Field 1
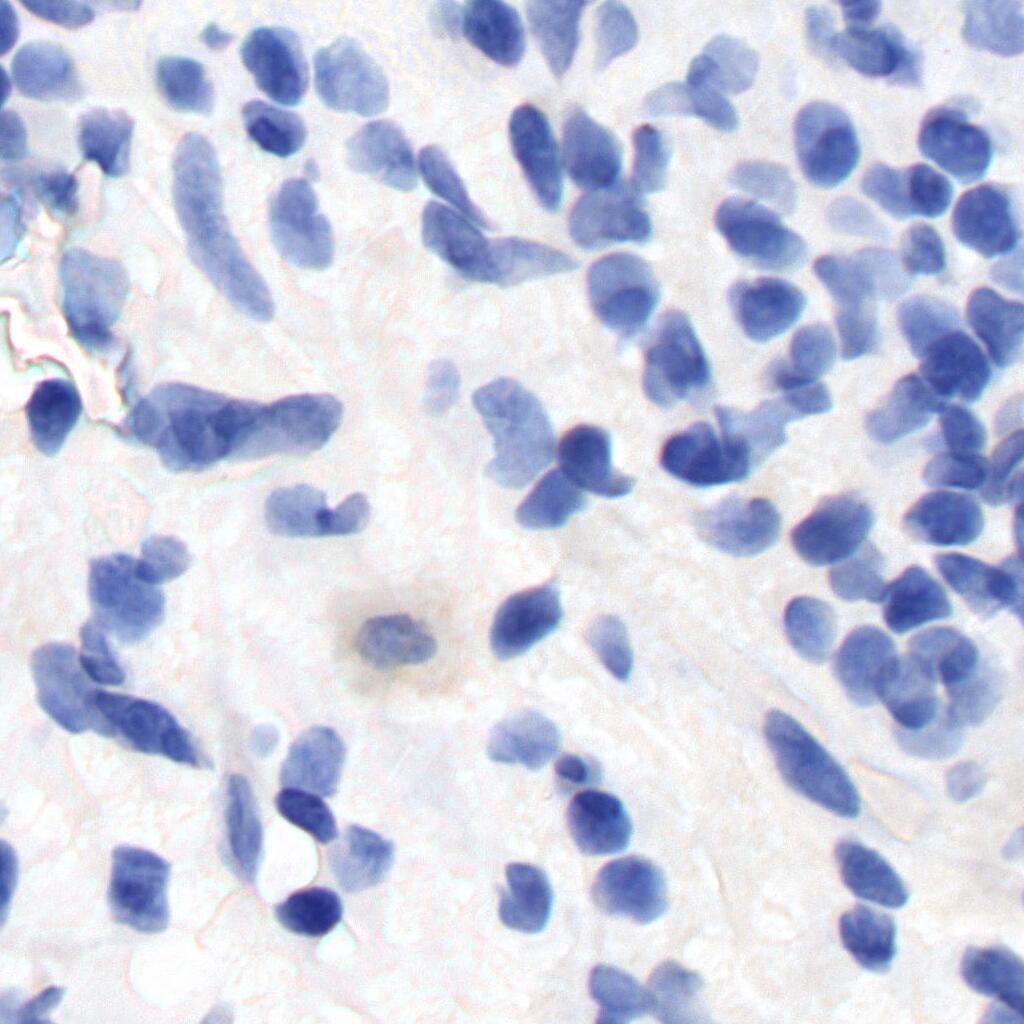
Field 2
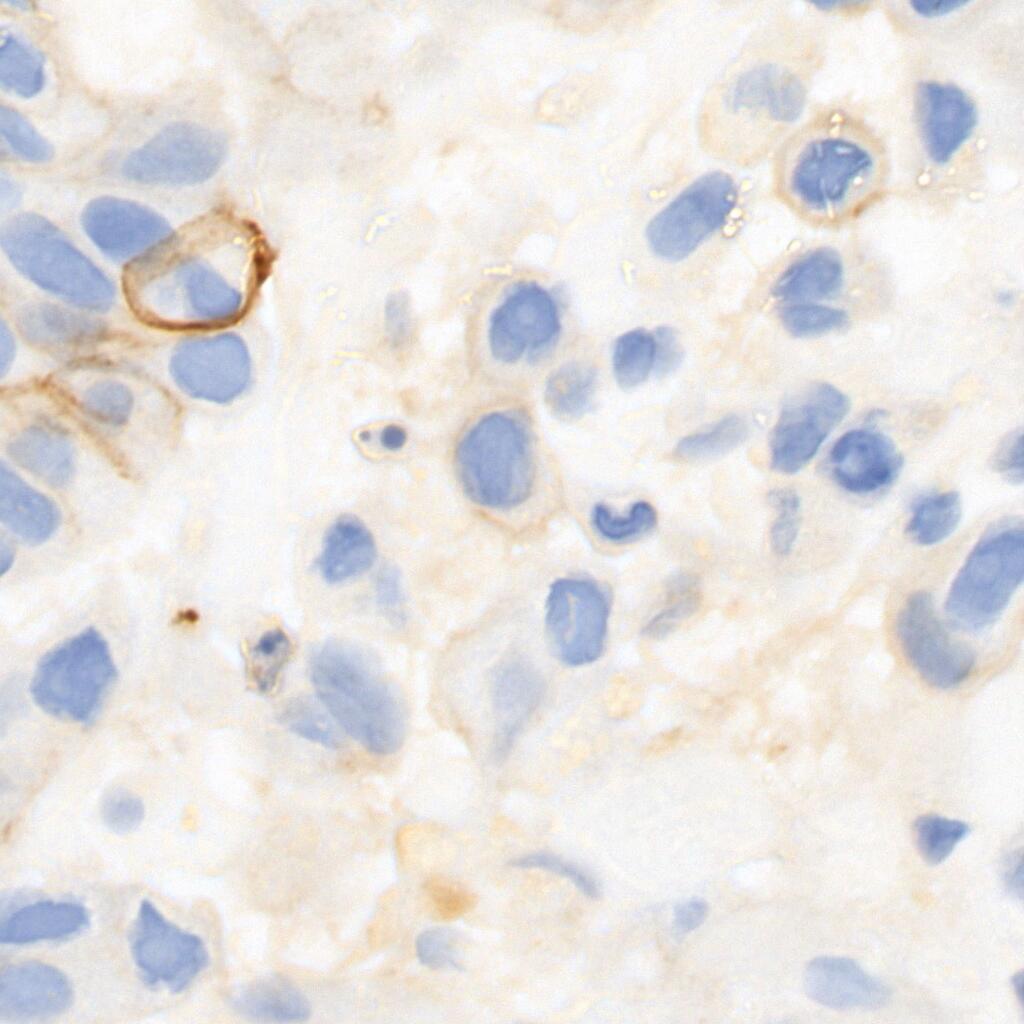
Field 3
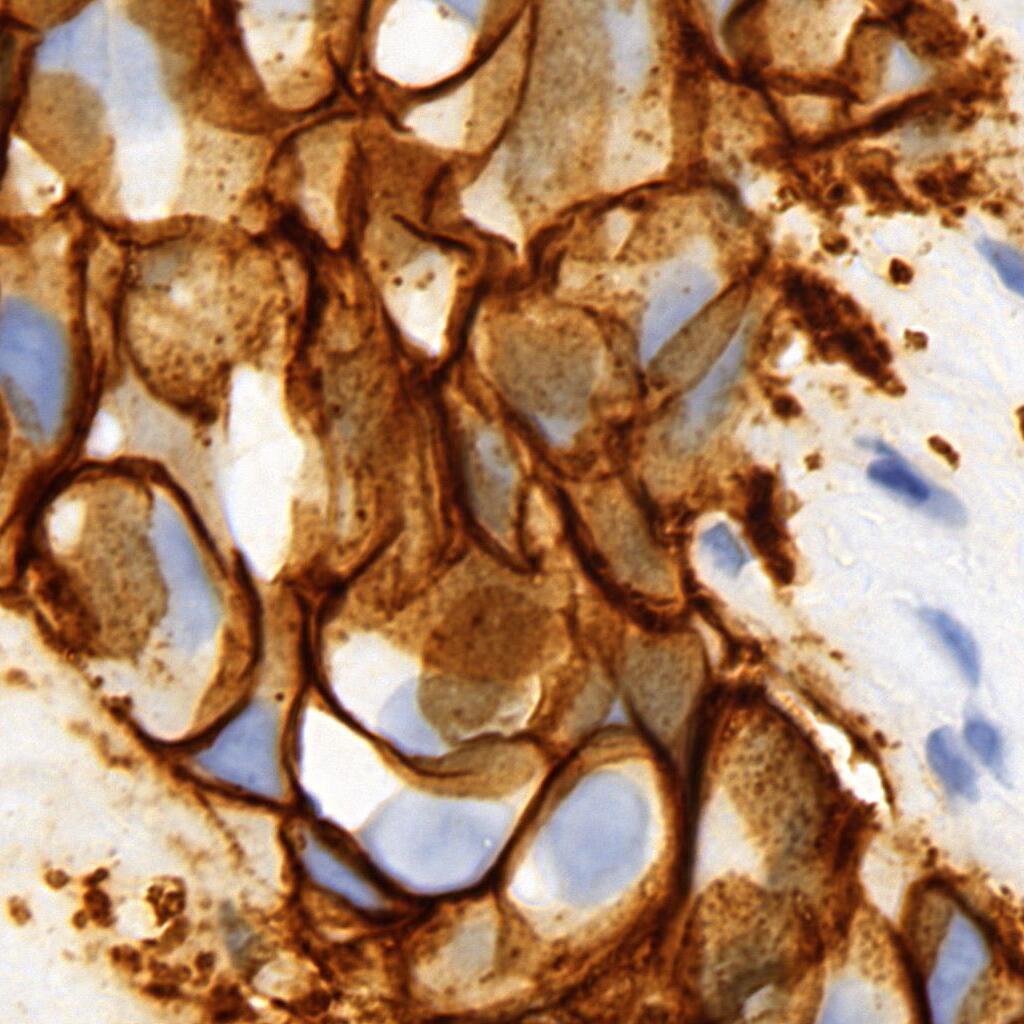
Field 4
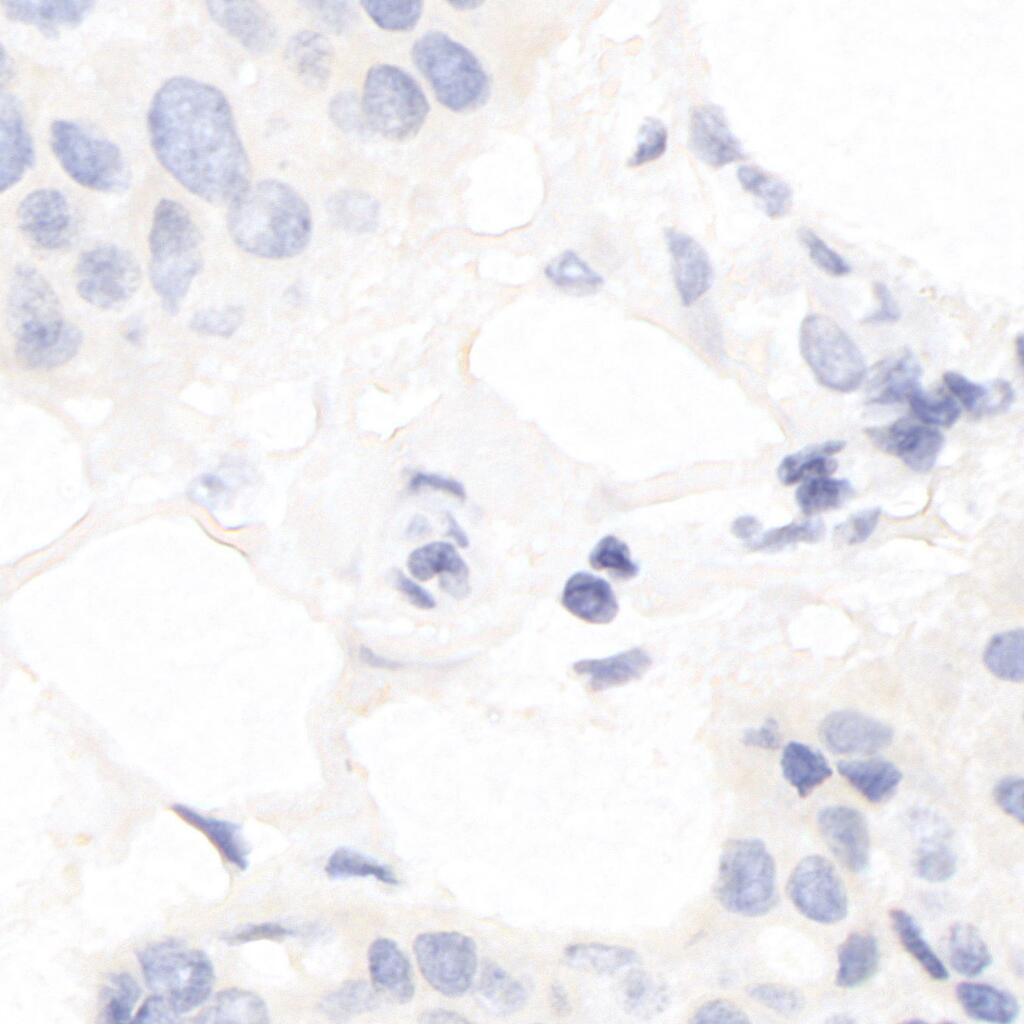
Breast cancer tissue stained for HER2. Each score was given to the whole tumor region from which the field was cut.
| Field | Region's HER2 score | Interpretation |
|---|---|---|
| 1 | 0 | negative |
| 2 | 1+ | negative |
| 3 | 3+ | positive |
| 4 | 0 | negative |